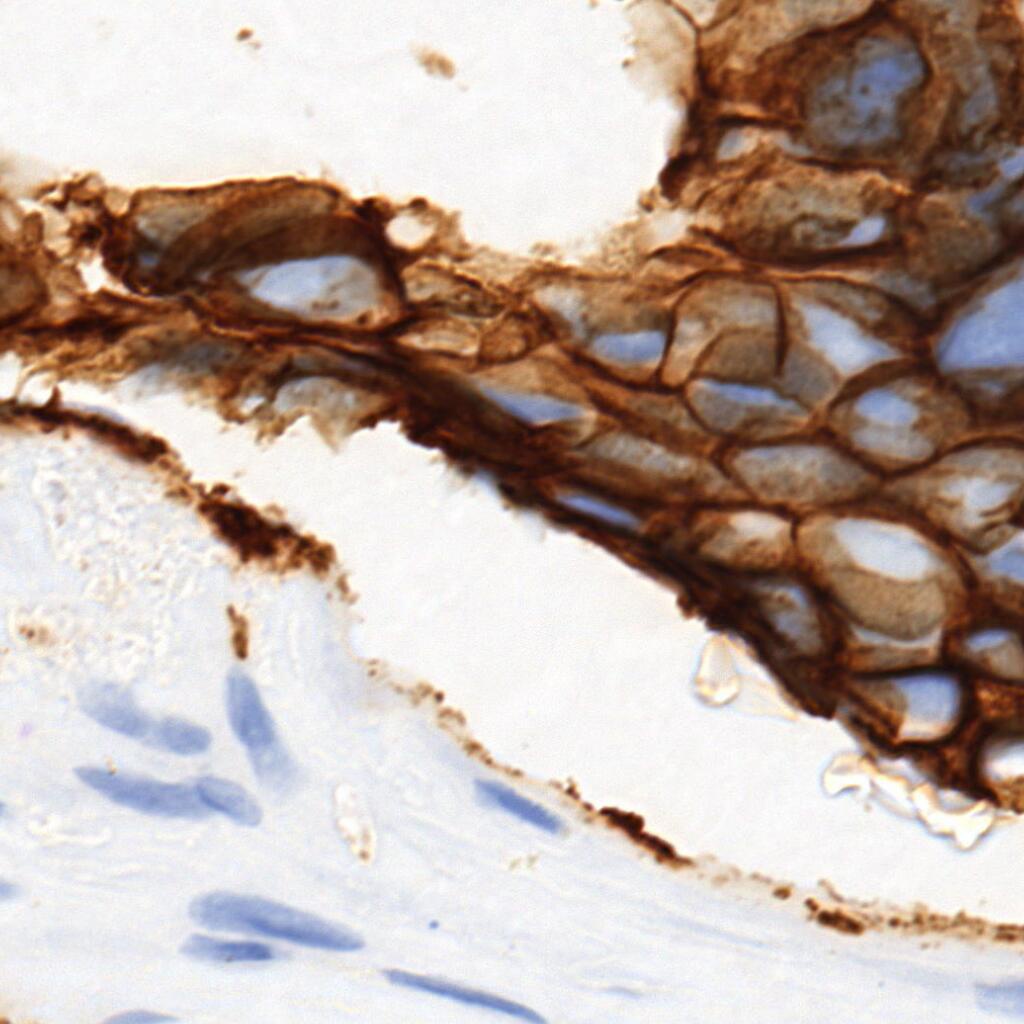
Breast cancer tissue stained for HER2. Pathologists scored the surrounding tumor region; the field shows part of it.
HER2 score of the region: 3+
Interpretation: positive